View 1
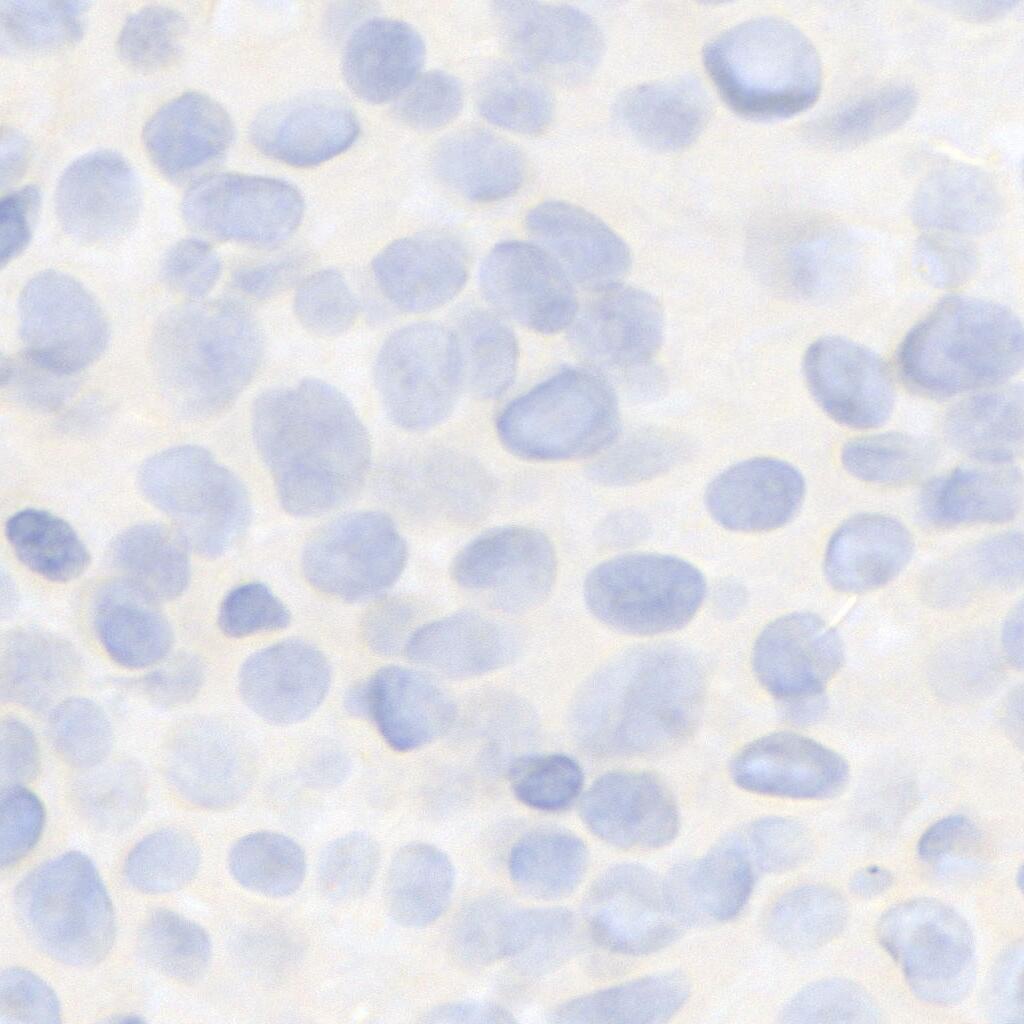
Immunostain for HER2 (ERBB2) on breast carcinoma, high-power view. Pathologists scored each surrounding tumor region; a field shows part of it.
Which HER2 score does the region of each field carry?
IHC score of the tumor region: 0, negative.
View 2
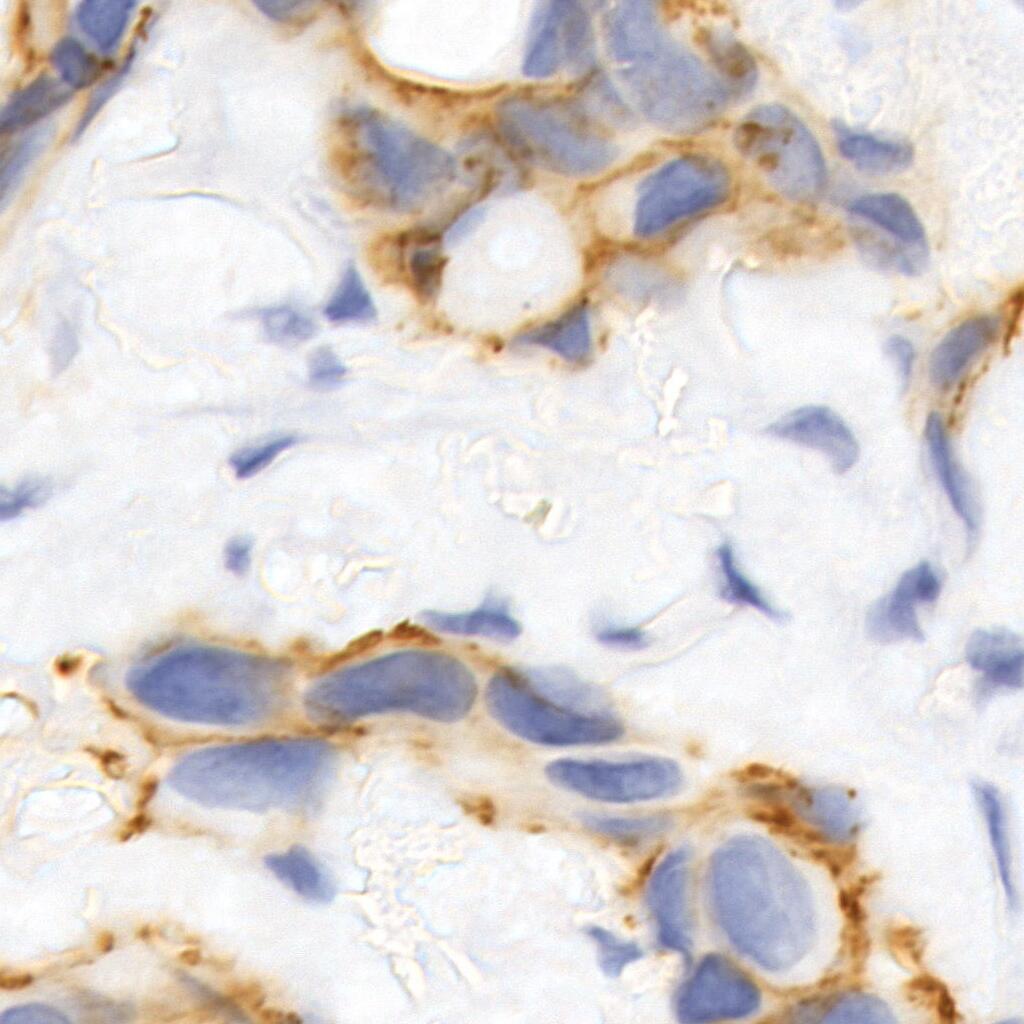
The region scores 1+, which is negative.